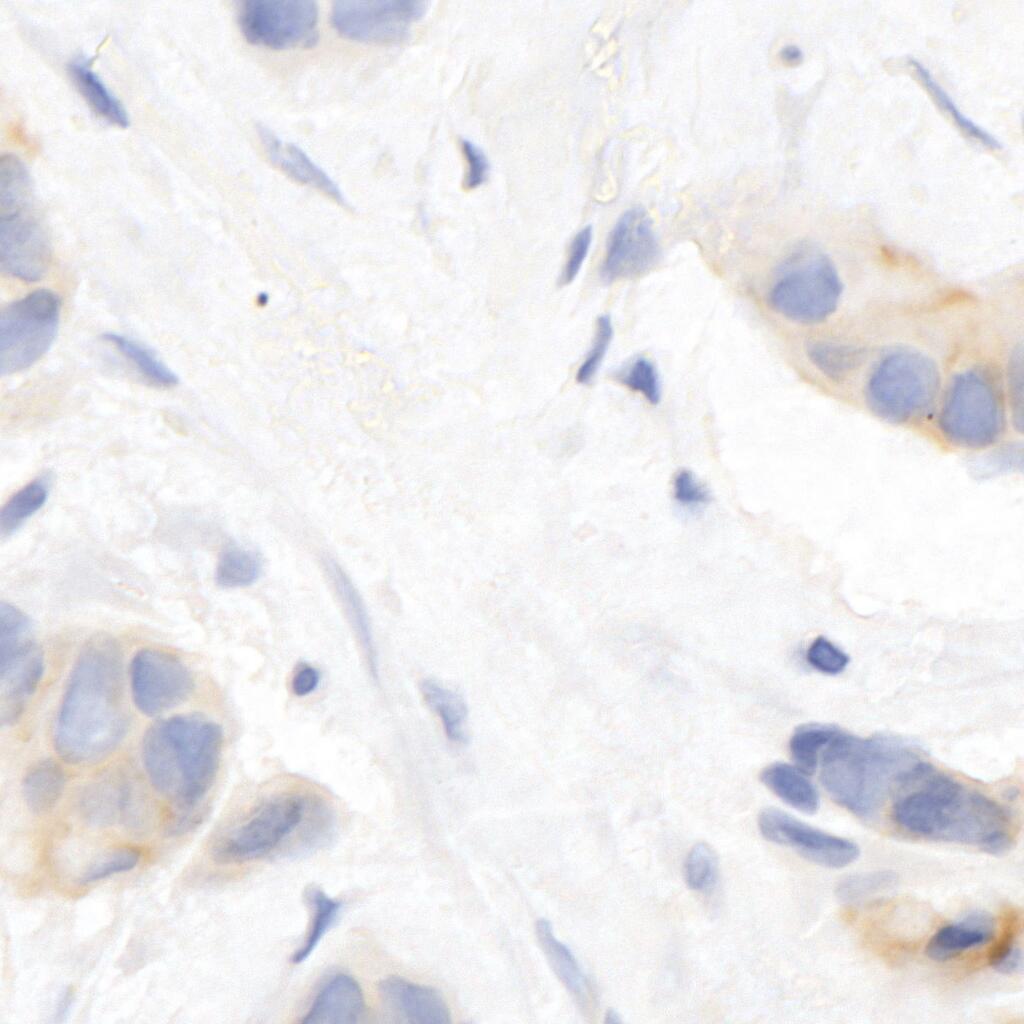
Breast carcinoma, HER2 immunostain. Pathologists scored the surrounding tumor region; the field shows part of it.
IHC score of the tumor region: 1+
Interpretation: negative